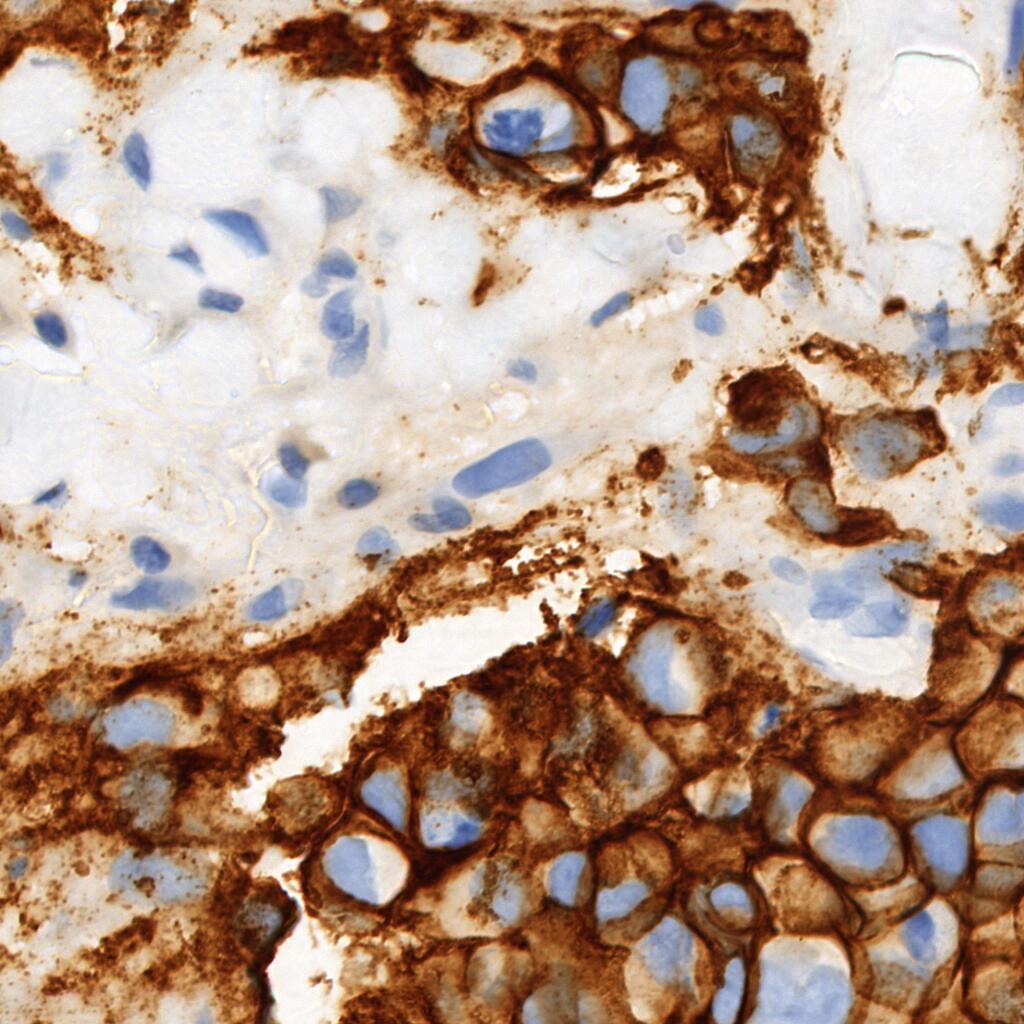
Immunostain for HER2 (ERBB2) on breast carcinoma, high-power view.
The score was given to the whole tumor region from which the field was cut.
The region scores 3+, which is positive.